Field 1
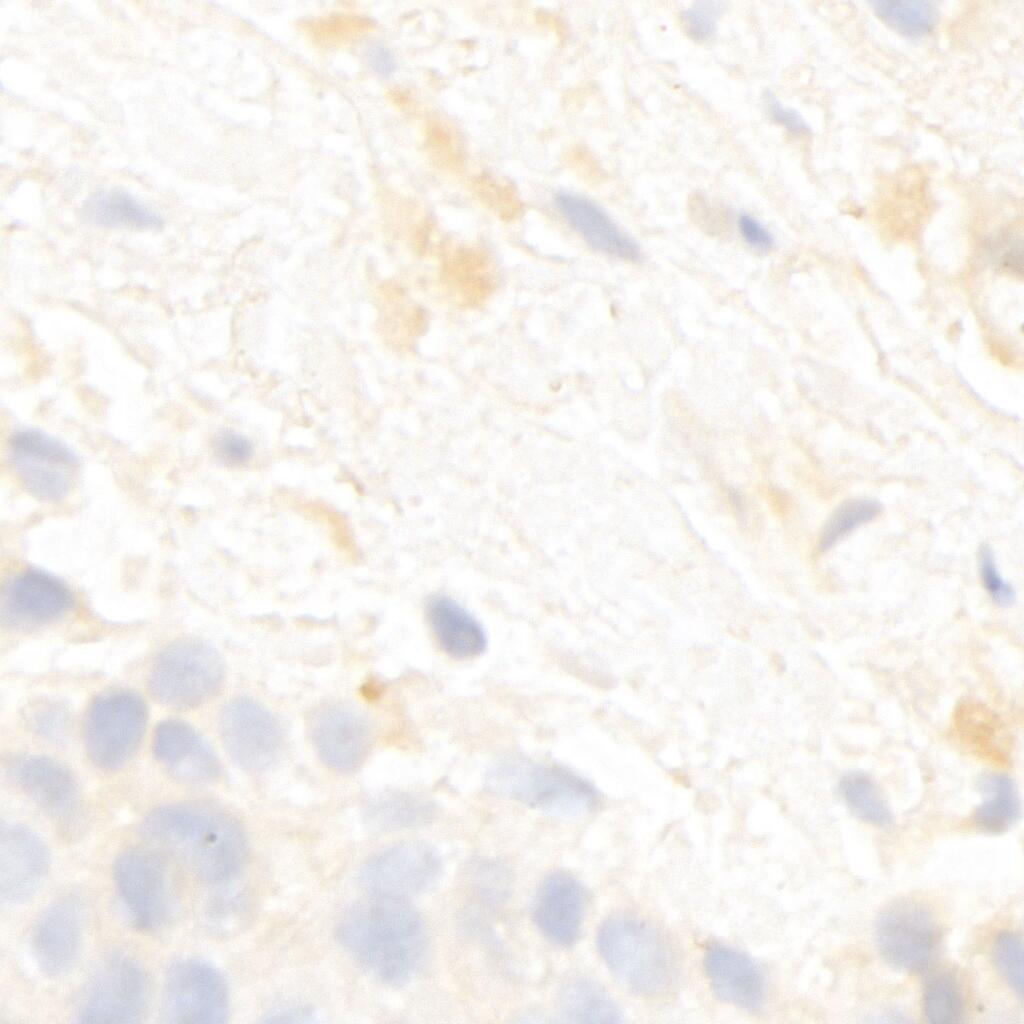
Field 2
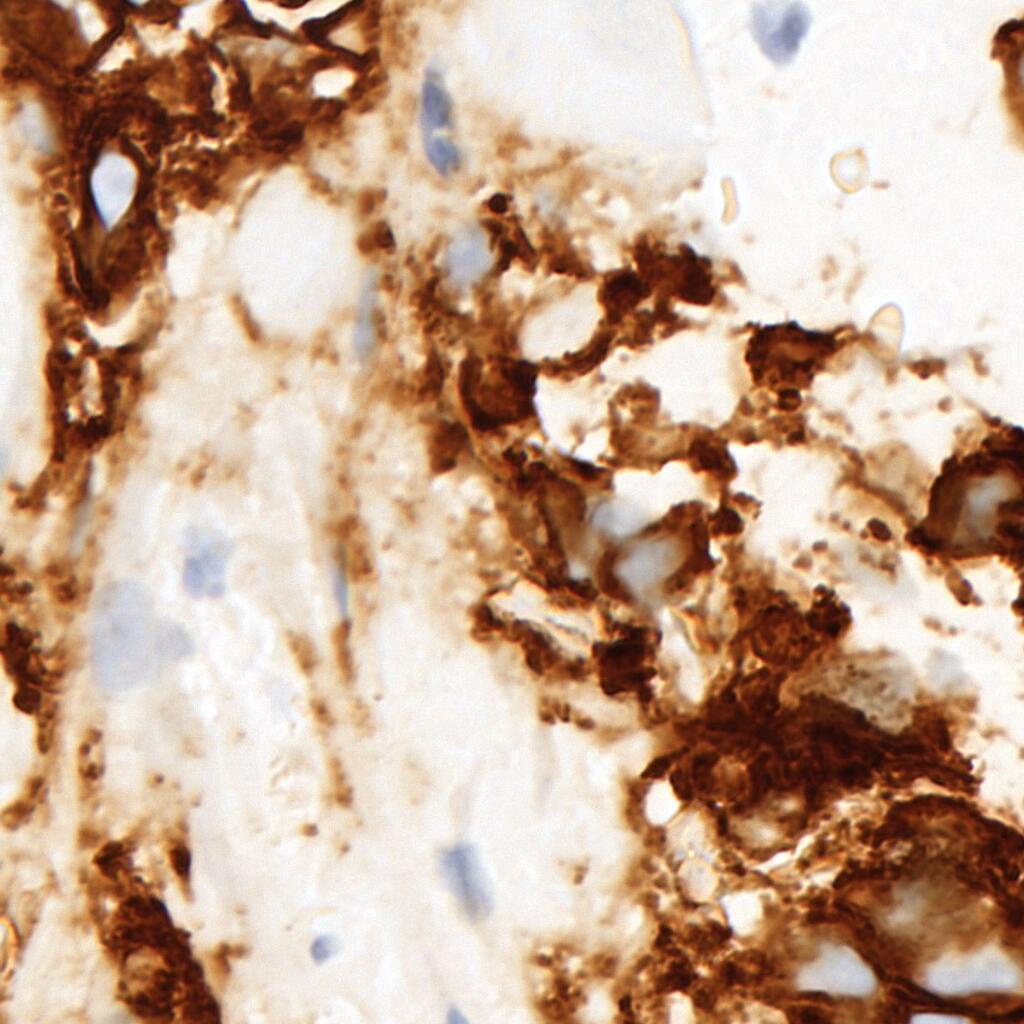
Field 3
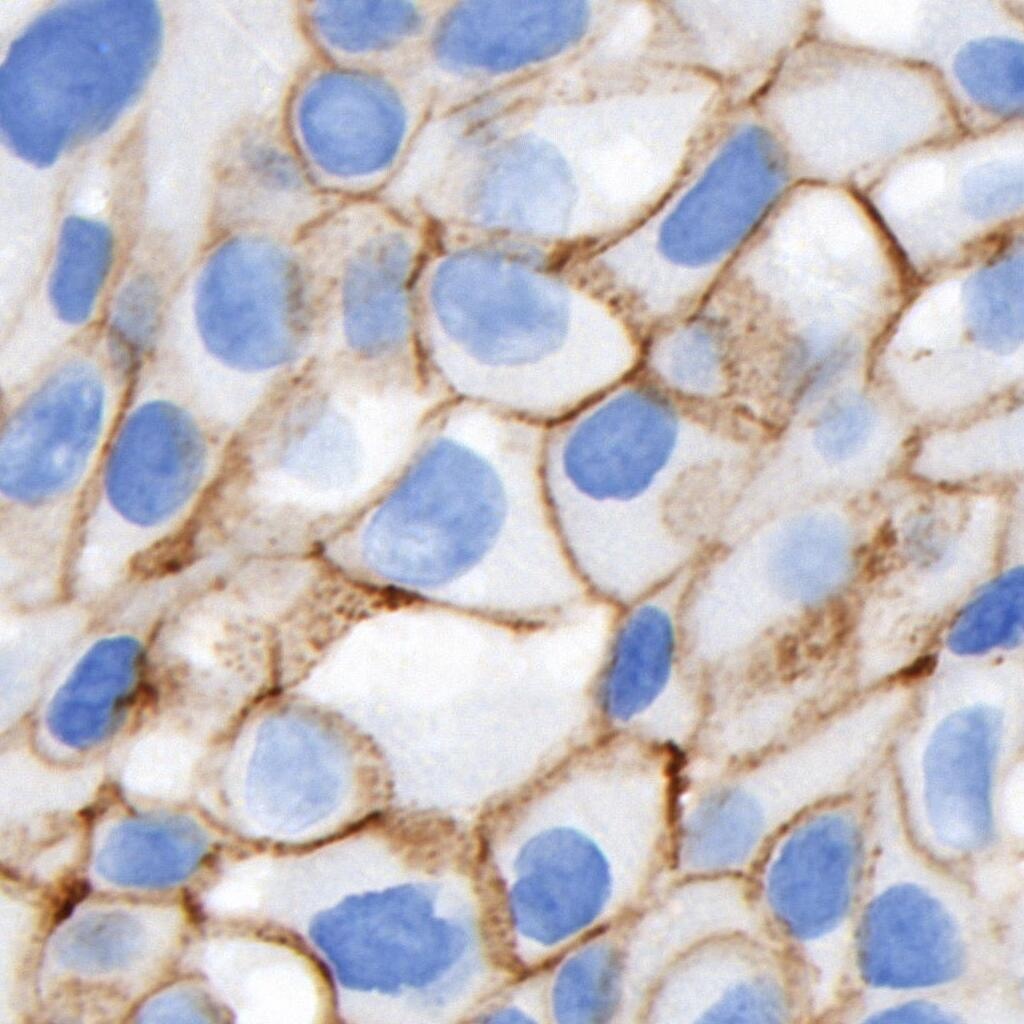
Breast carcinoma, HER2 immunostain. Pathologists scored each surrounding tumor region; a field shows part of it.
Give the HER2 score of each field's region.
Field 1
HER2 score of the region: 0, negative.
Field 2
IHC score of the tumor region: 3+, positive.
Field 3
The region scores 2+, which is equivocal.